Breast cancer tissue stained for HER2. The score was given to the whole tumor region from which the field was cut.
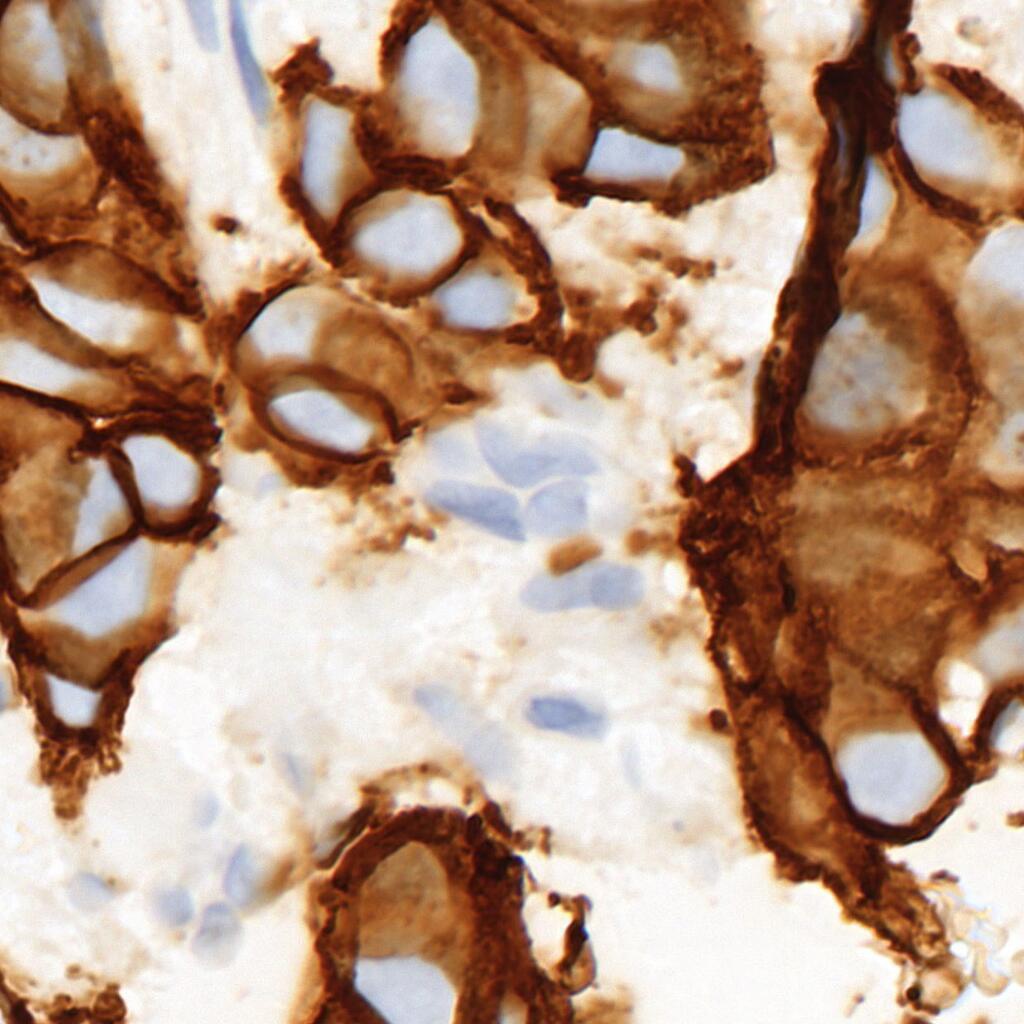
HER2 score of the region: 3+
Interpretation: positive